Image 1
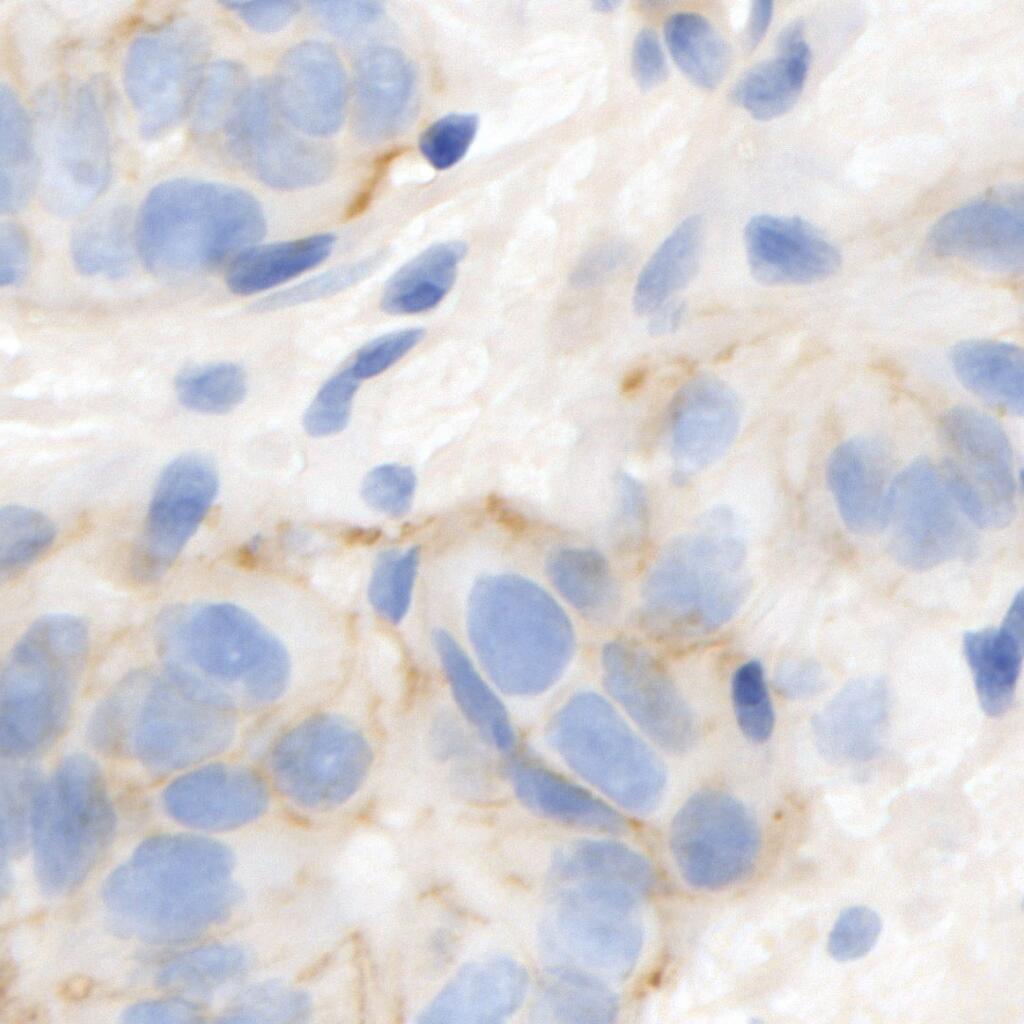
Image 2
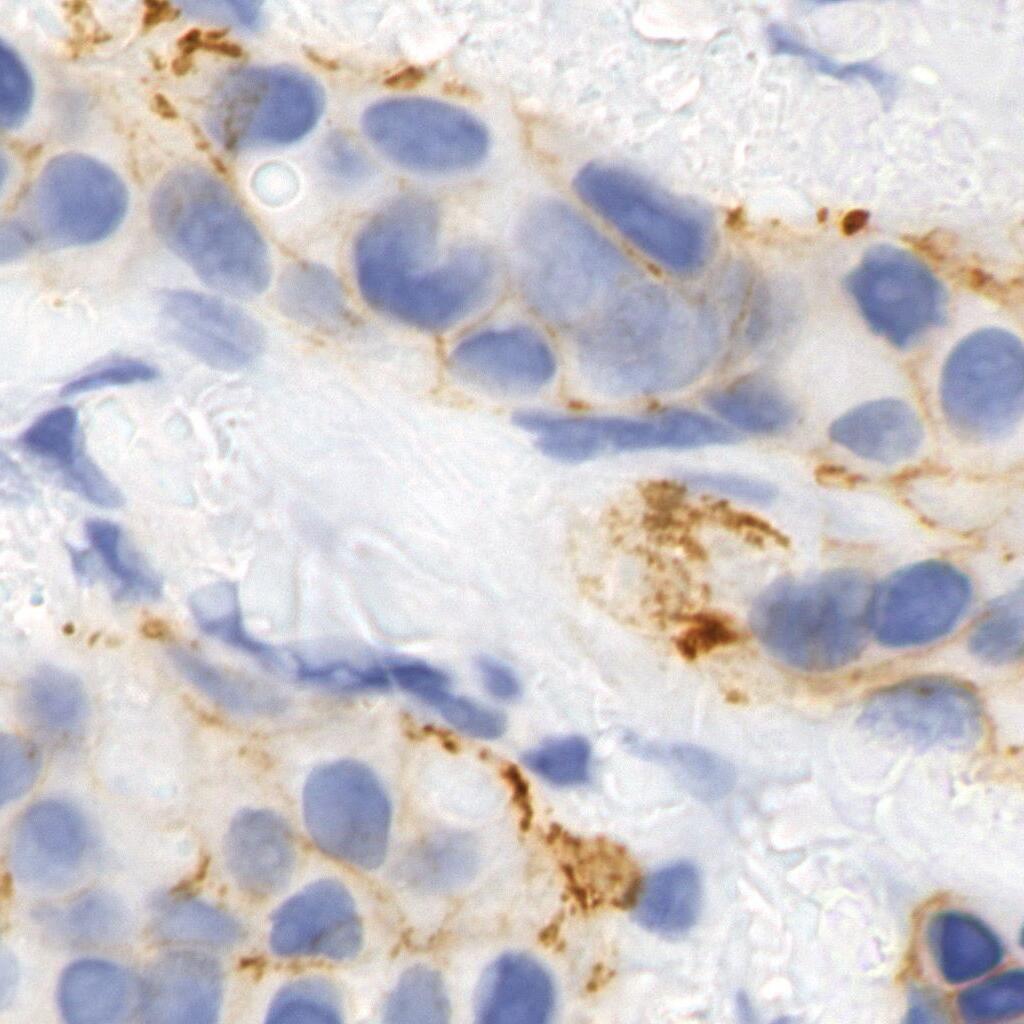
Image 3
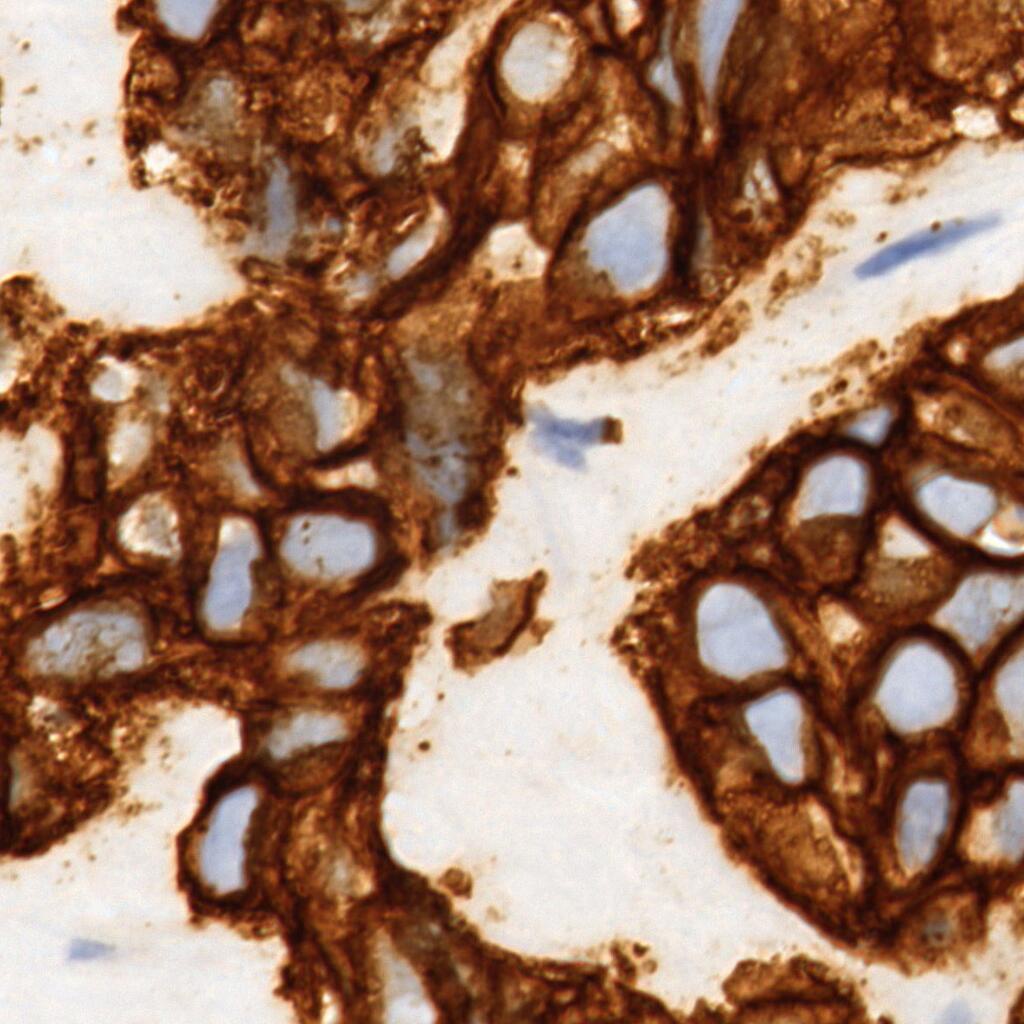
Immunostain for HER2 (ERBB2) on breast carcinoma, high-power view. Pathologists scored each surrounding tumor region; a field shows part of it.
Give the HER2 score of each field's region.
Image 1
Region's HER2 IHC score: 1+, negative. This score means faint or weak, incomplete membrane staining. One field does not decide a patient's score, which is read over all tumor cells in the specimen.
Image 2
The region is negative for HER2 by immunohistochemistry (score 1+).
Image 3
The region scores 3+, which is positive.